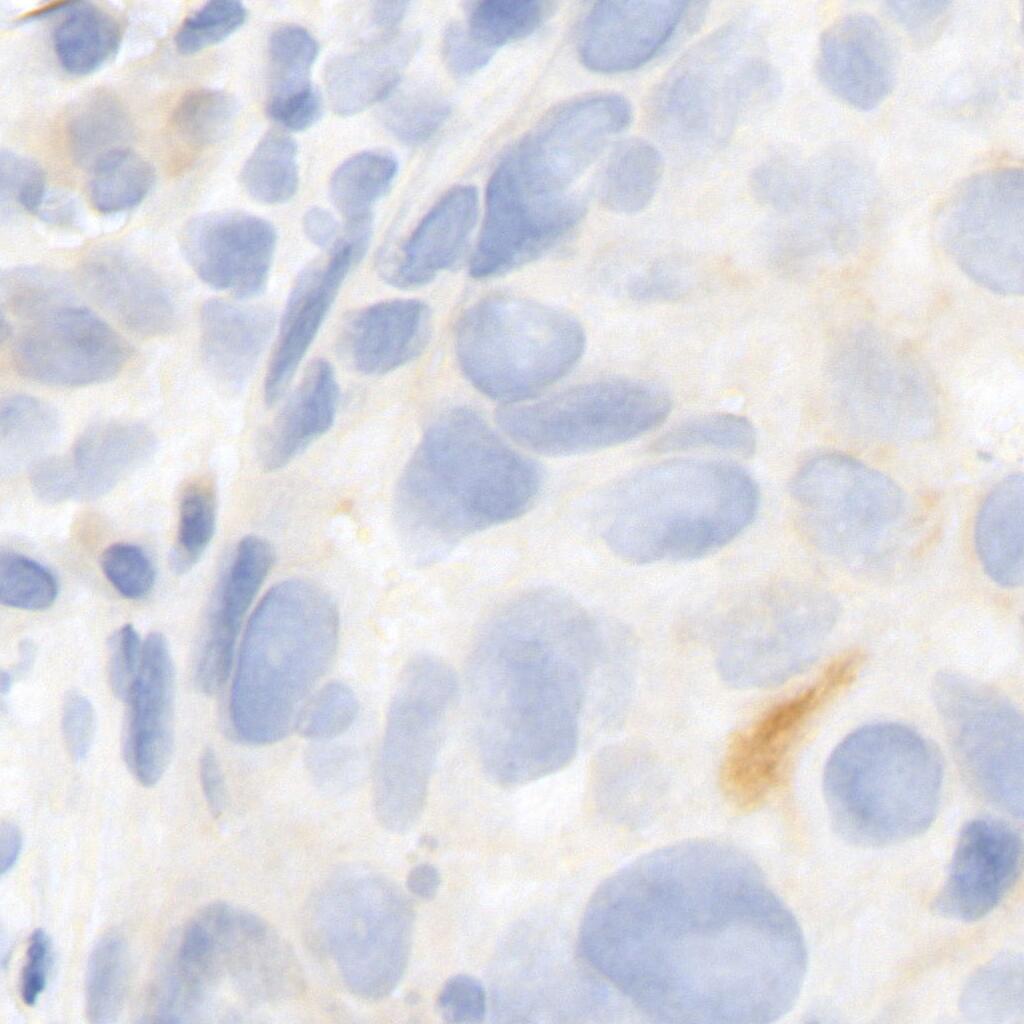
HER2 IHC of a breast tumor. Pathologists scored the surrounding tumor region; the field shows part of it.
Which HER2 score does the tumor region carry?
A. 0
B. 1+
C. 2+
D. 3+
A. 0